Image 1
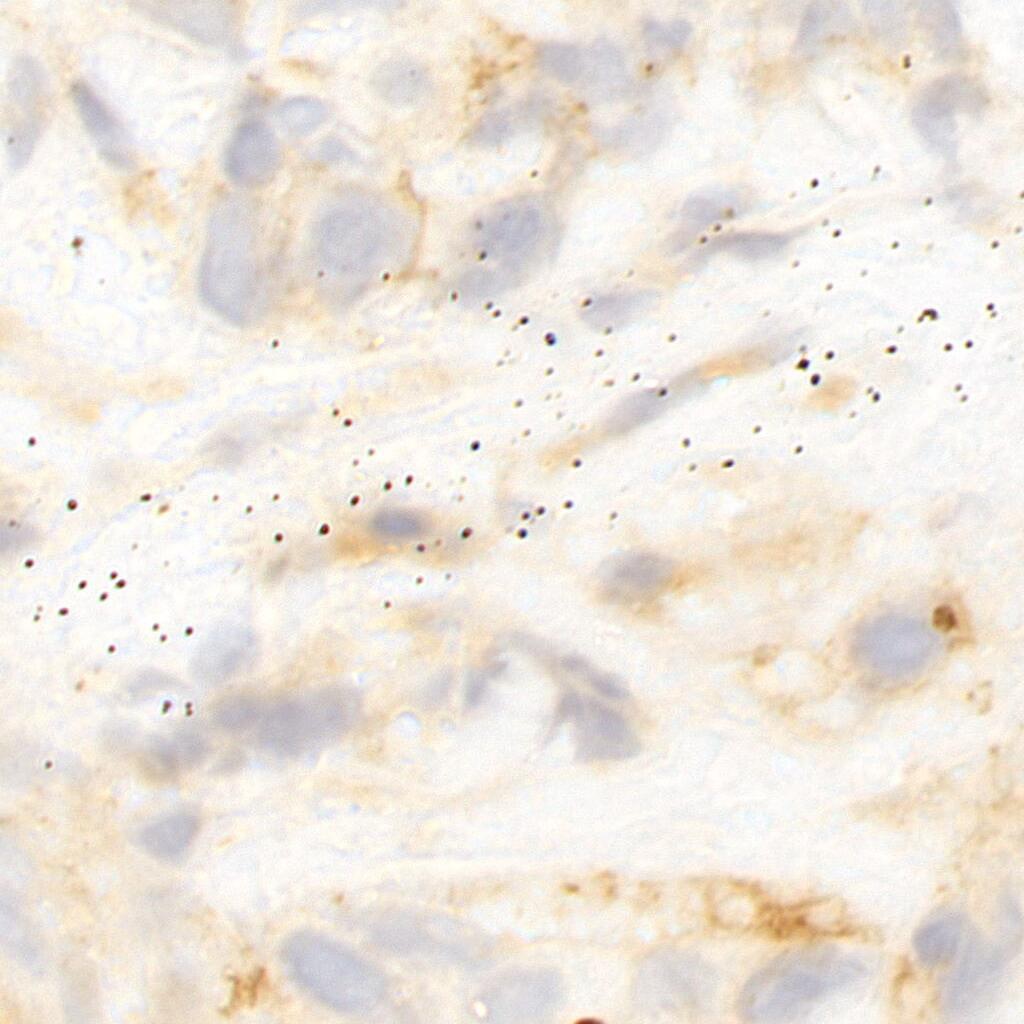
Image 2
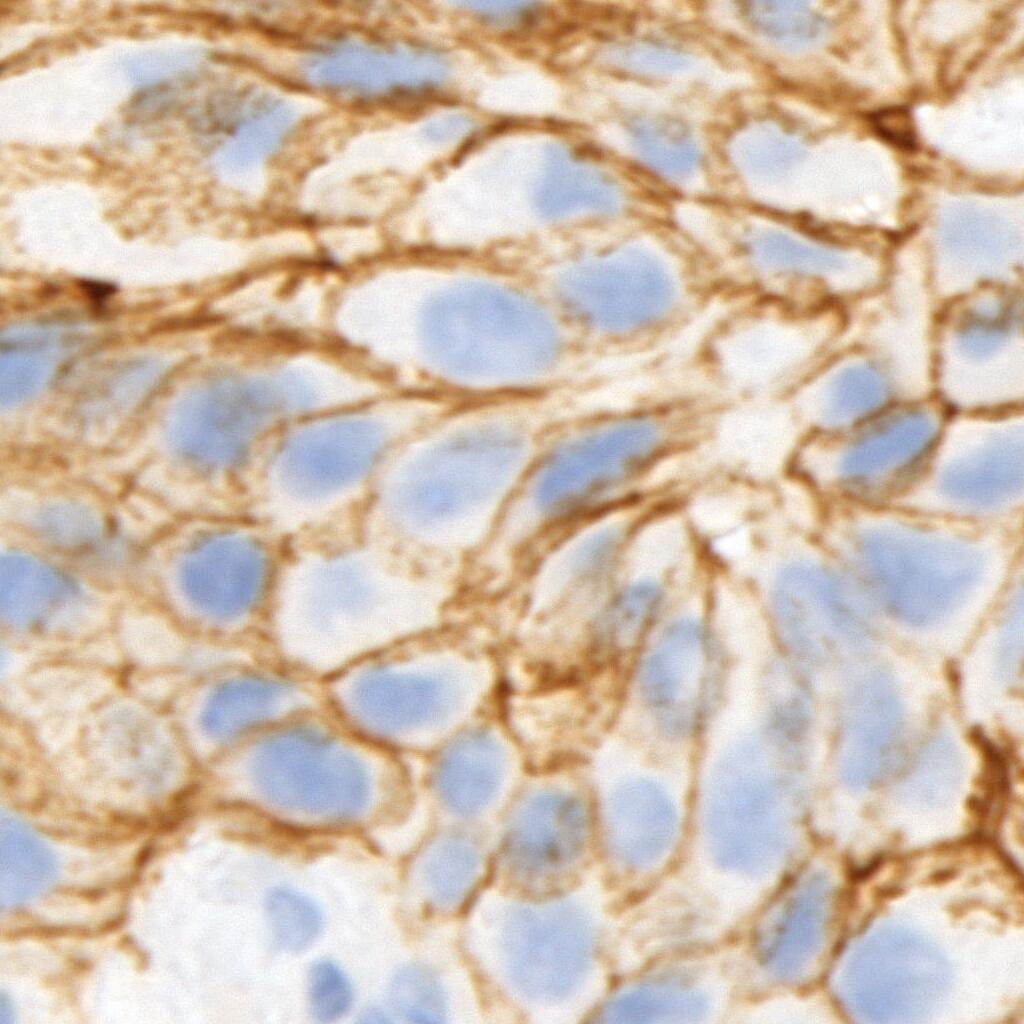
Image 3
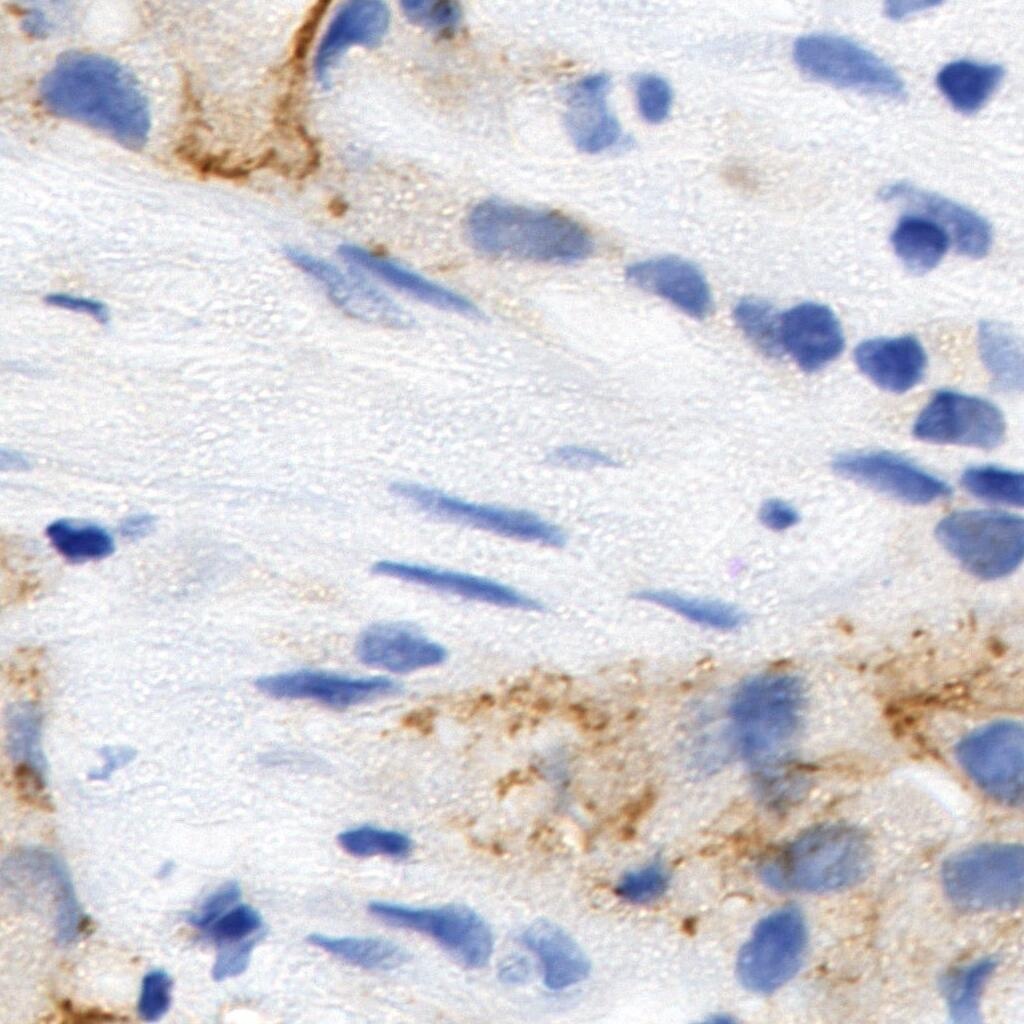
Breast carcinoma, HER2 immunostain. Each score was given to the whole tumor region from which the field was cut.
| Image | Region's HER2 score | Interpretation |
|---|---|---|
| 1 | 1+ | negative |
| 2 | 2+ | equivocal |
| 3 | 2+ | equivocal |